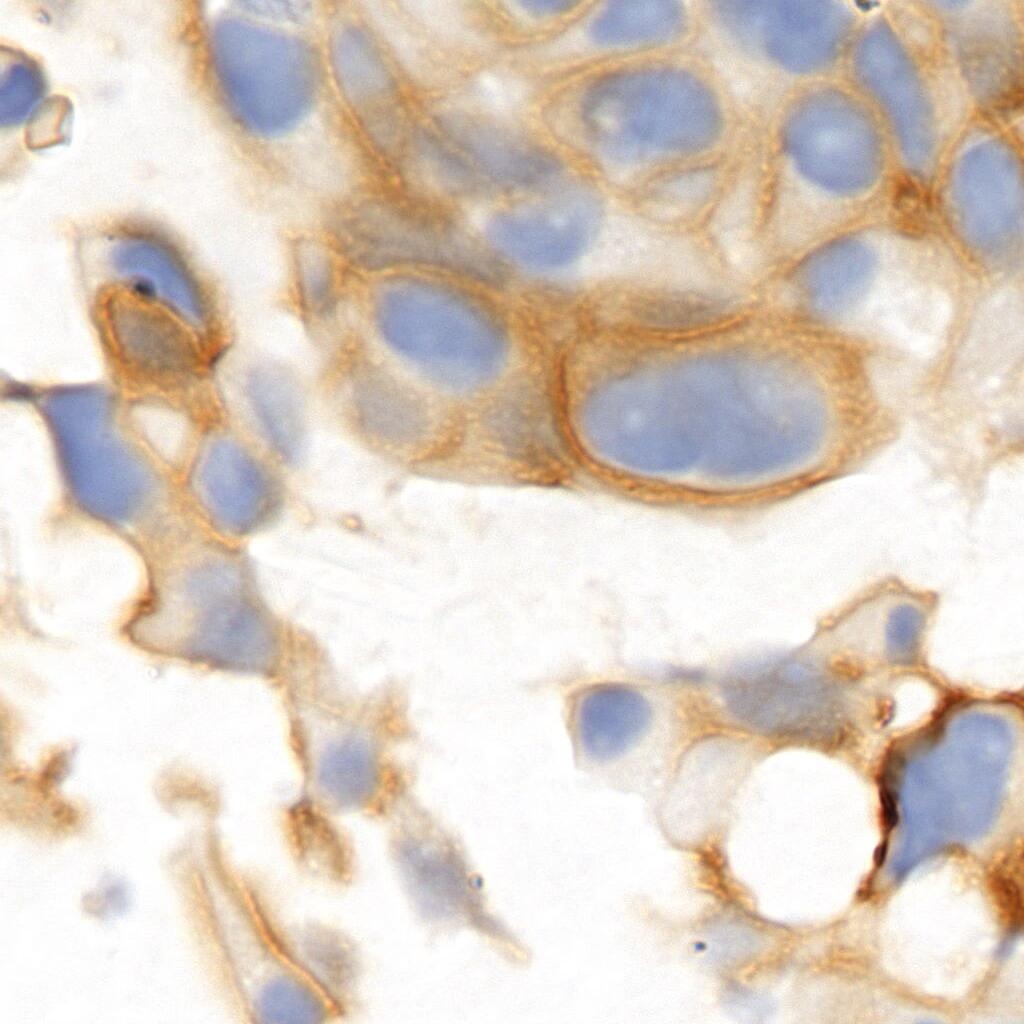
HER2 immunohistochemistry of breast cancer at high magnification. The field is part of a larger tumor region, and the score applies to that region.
The region scores 2+, a score defined as weak to moderate complete membrane staining in more than 10% of tumor cells. The result is equivocal.